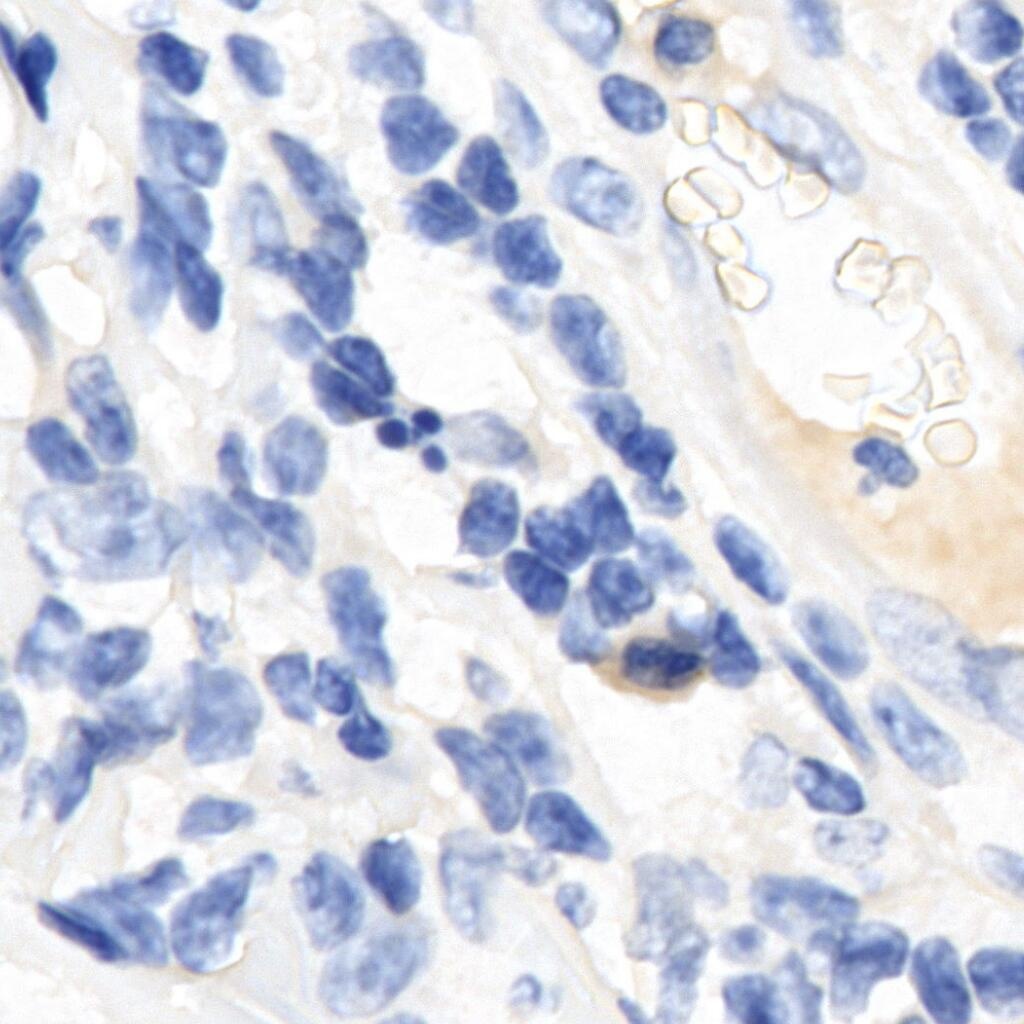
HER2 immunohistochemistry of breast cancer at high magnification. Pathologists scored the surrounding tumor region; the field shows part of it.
Region's HER2 IHC score: 0
Interpretation: negative